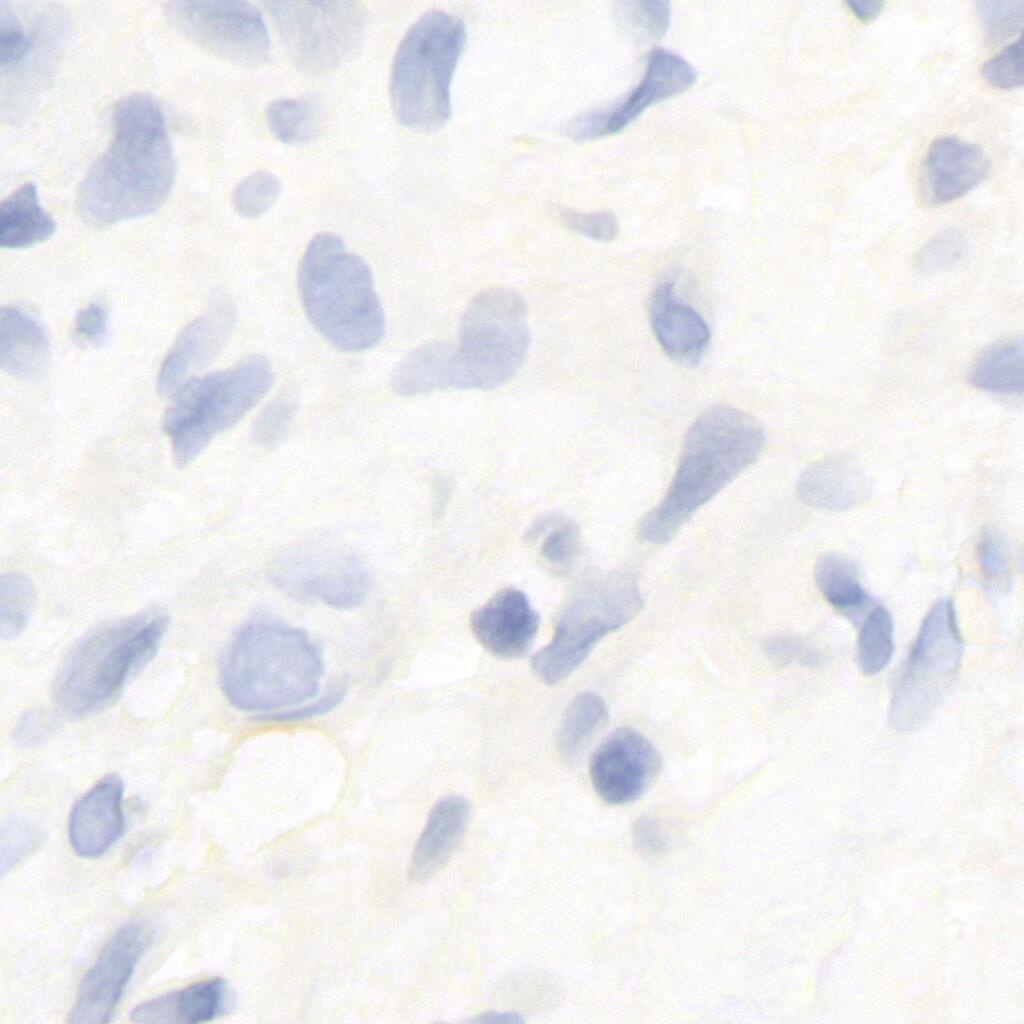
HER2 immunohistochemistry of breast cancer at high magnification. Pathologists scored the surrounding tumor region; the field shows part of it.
IHC score of the tumor region: 0, negative. A patient's HER2 score is read over the whole tumor, not one field.